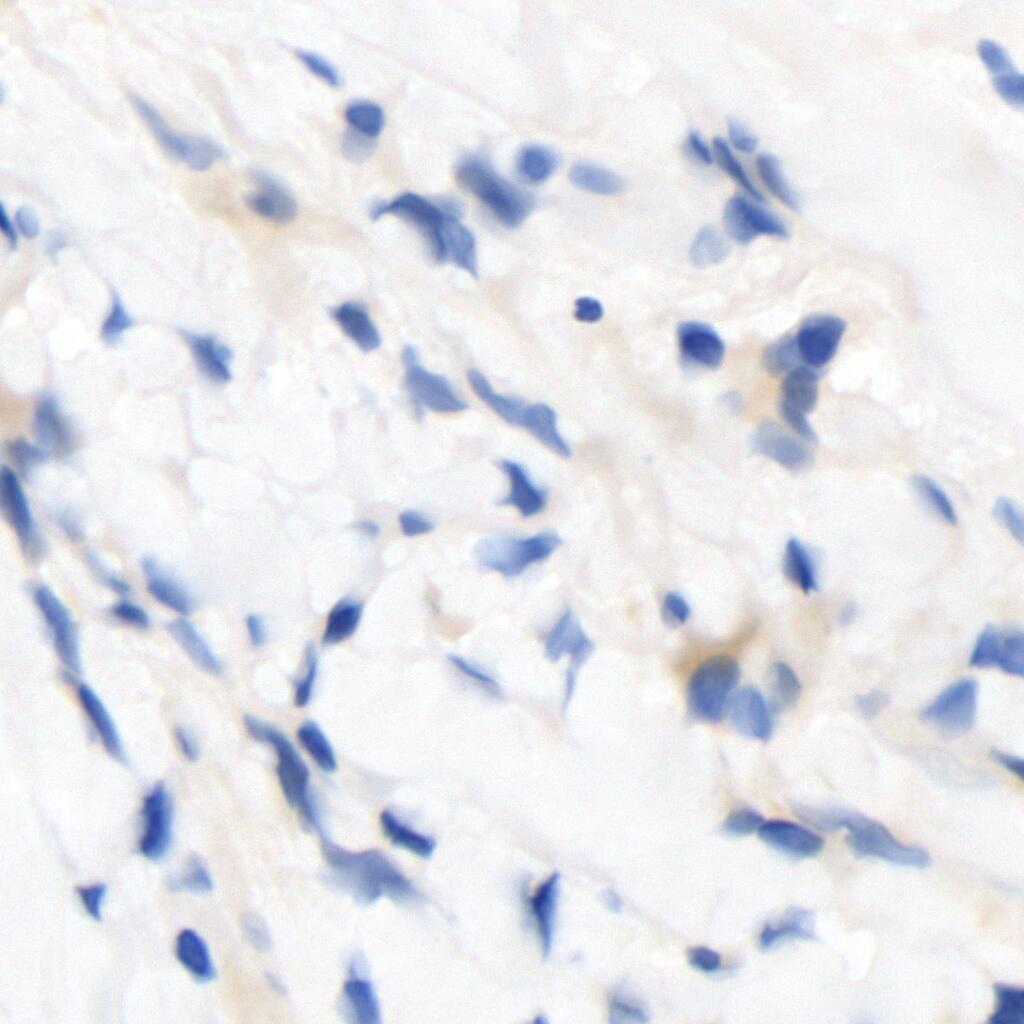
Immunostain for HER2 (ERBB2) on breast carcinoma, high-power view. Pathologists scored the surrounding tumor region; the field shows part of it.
IHC score of the tumor region: 0
Interpretation: negative